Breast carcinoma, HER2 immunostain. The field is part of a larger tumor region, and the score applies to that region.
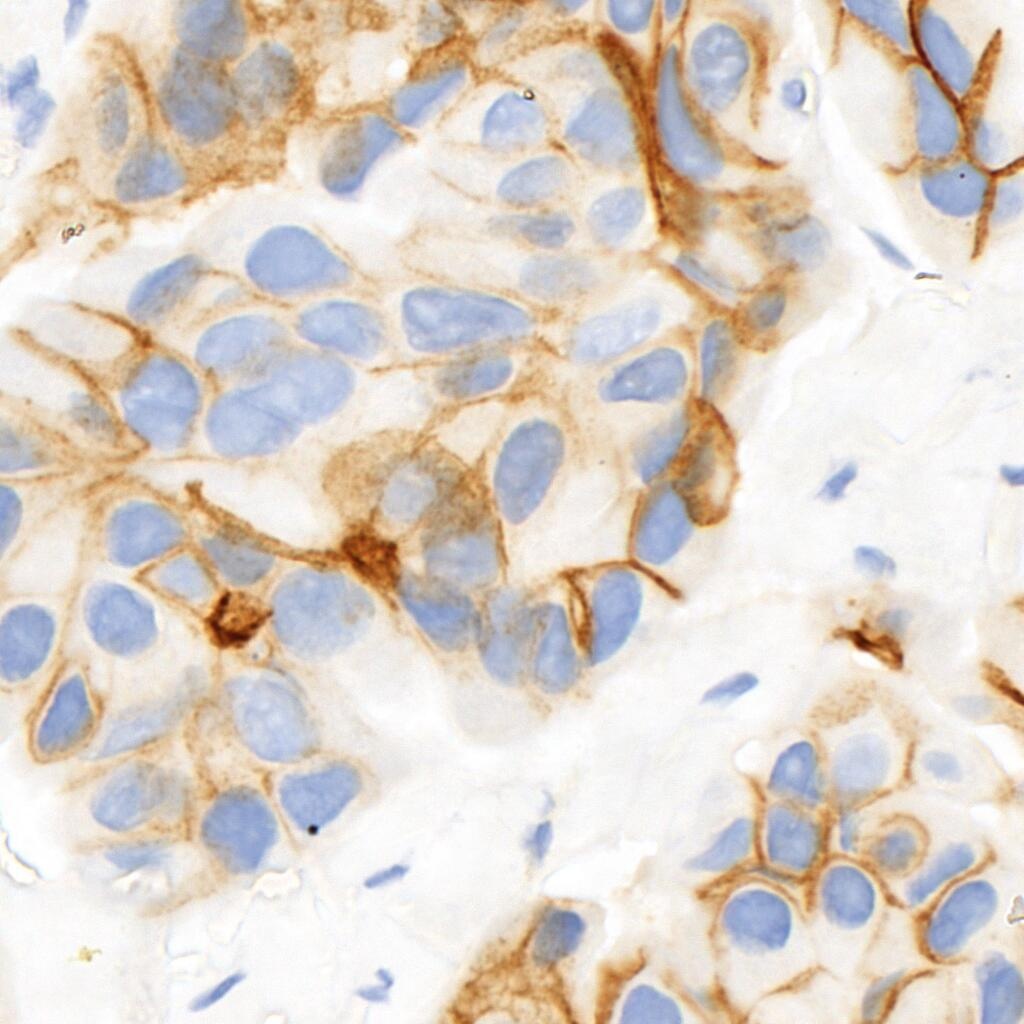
{"region_her2_score": "2+", "interpretation": "equivocal"}